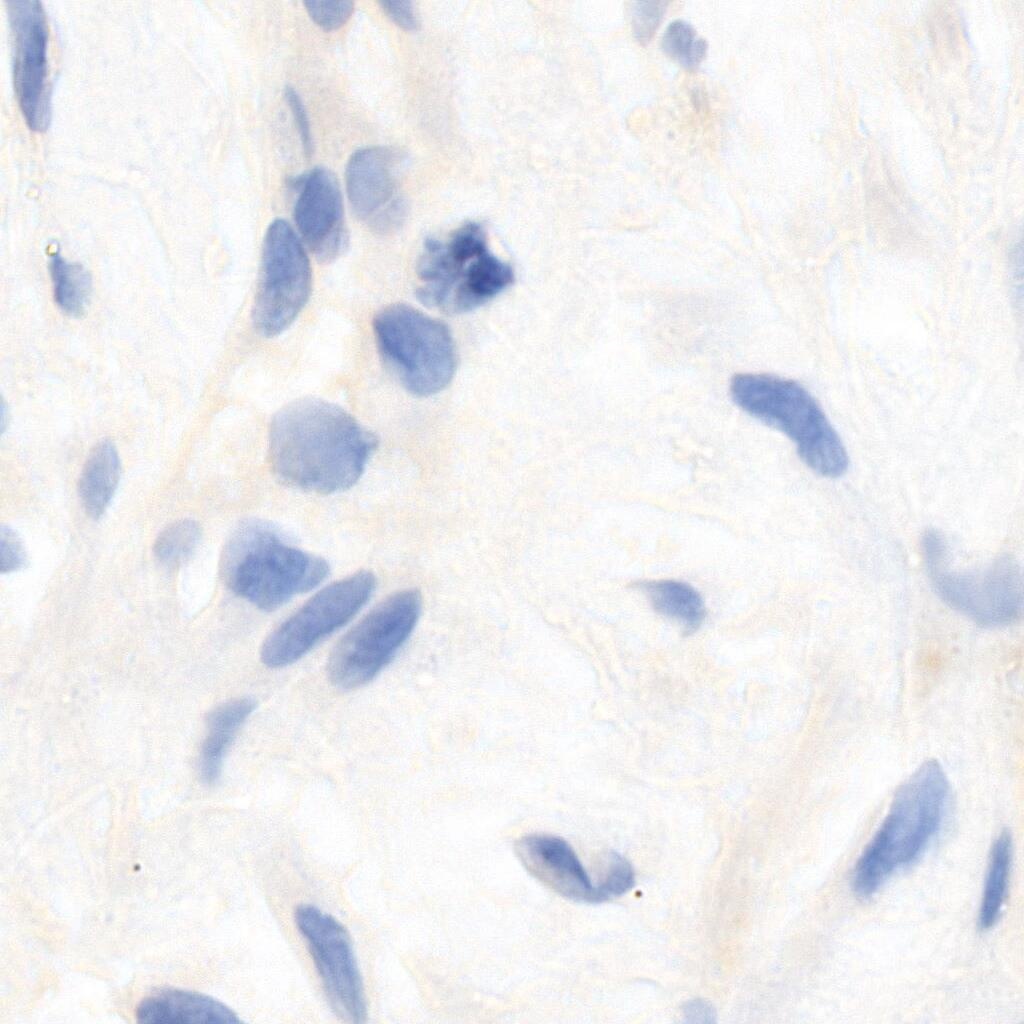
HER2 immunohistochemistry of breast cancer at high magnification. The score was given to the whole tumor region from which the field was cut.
The region scores 0, which is negative.